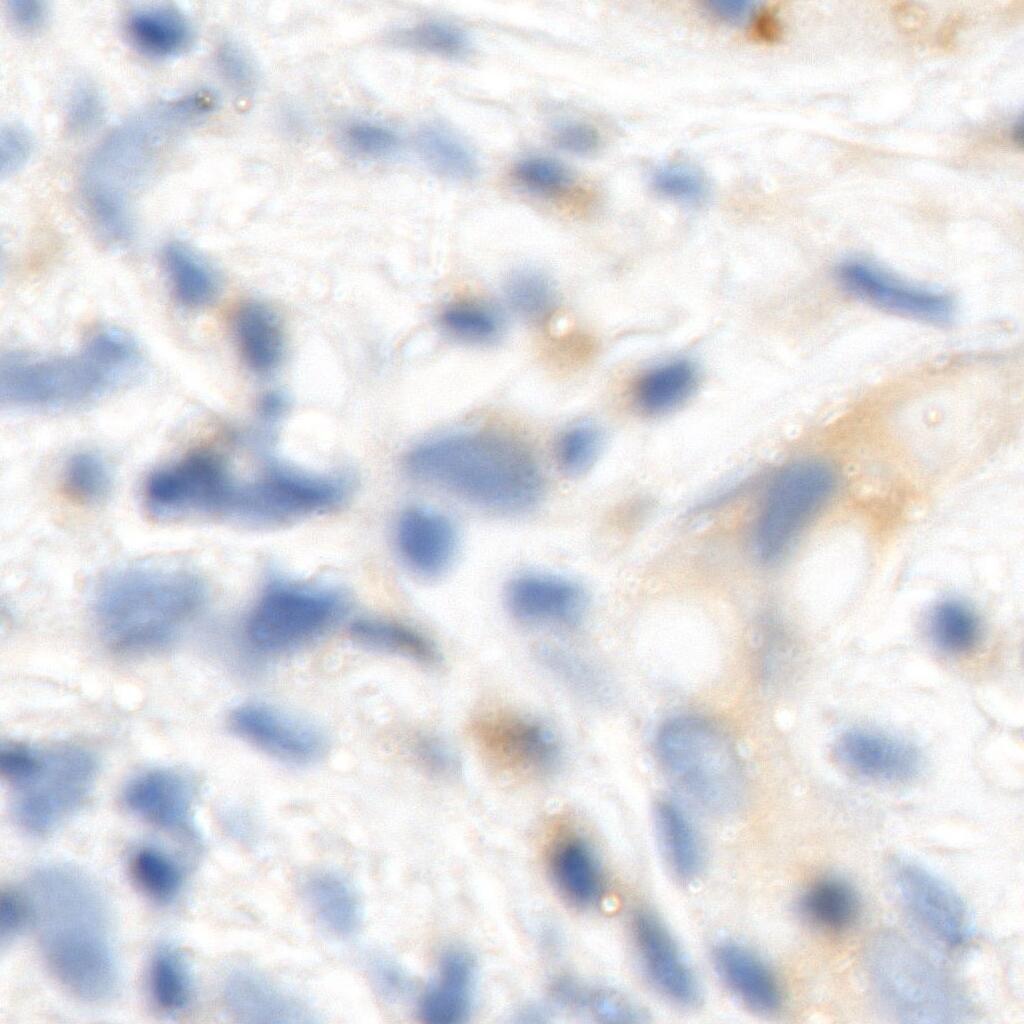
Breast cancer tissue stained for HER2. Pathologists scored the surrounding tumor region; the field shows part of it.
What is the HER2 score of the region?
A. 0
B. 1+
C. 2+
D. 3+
A. 0